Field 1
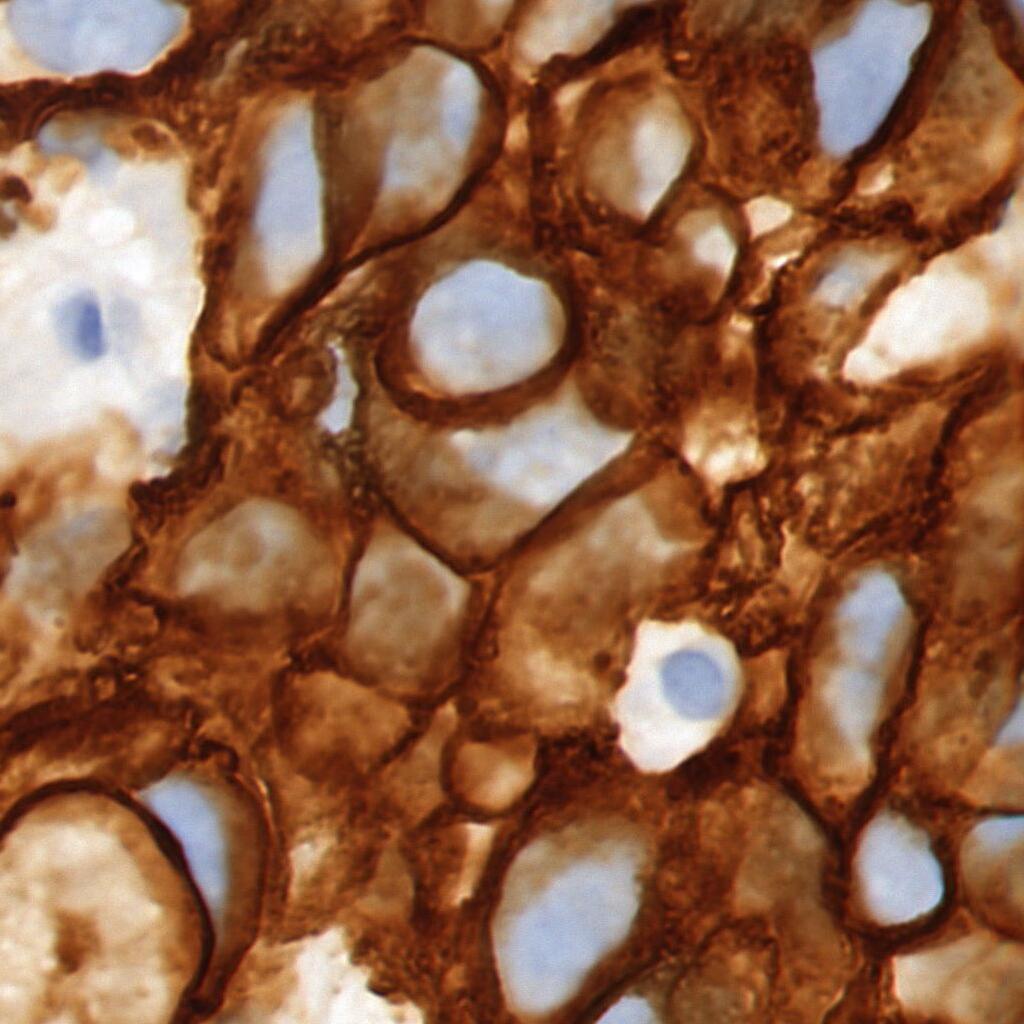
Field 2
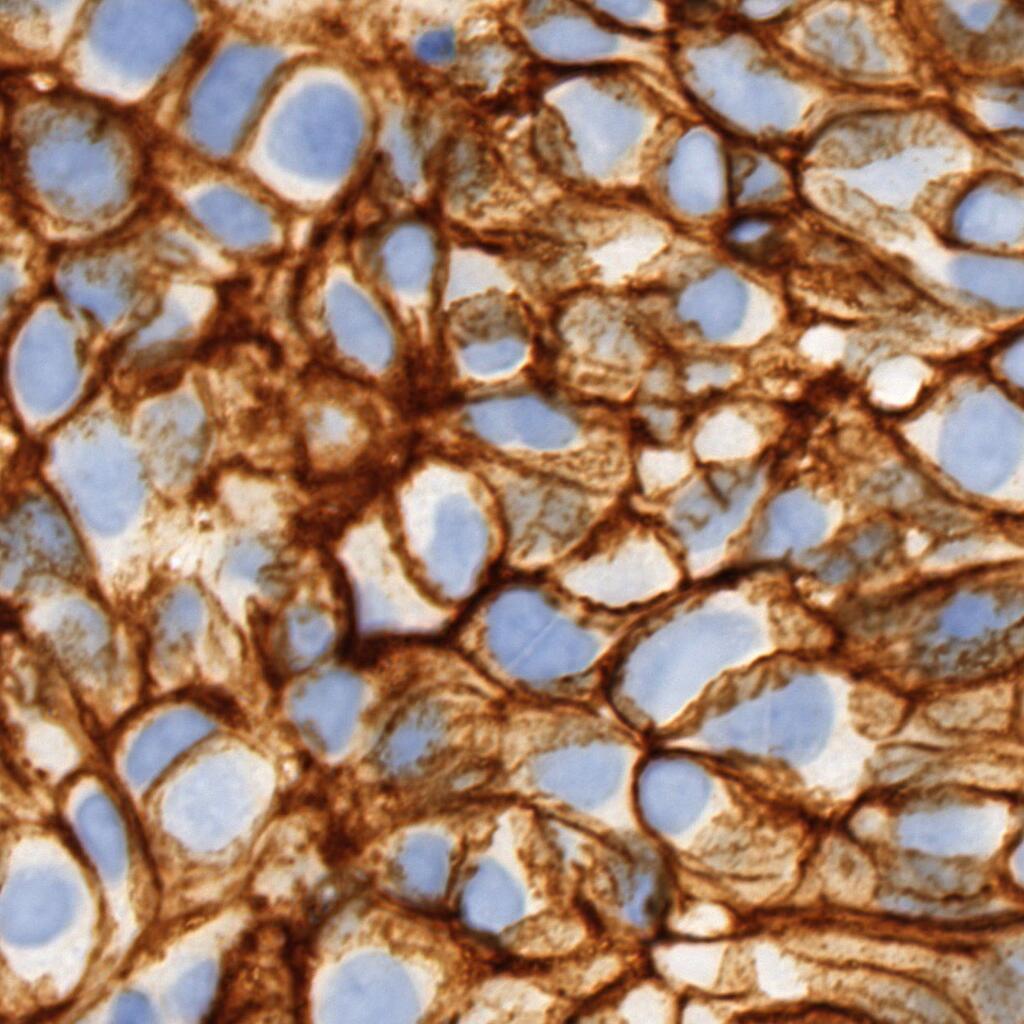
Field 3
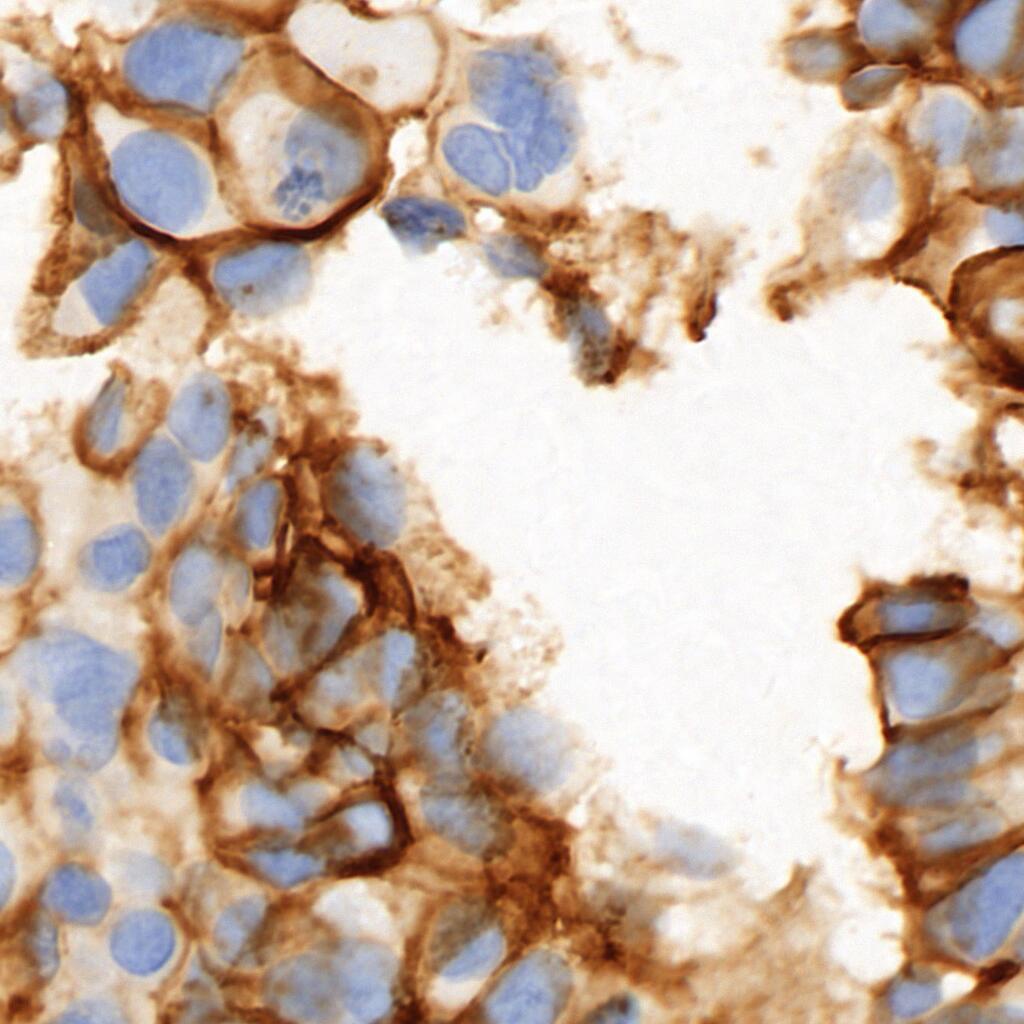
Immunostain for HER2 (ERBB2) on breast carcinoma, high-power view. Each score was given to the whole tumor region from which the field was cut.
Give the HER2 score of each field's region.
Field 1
The region scores 3+, which is positive.
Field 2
The region scores 3+, which is positive.
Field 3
Region's HER2 IHC score: 3+ (positive).